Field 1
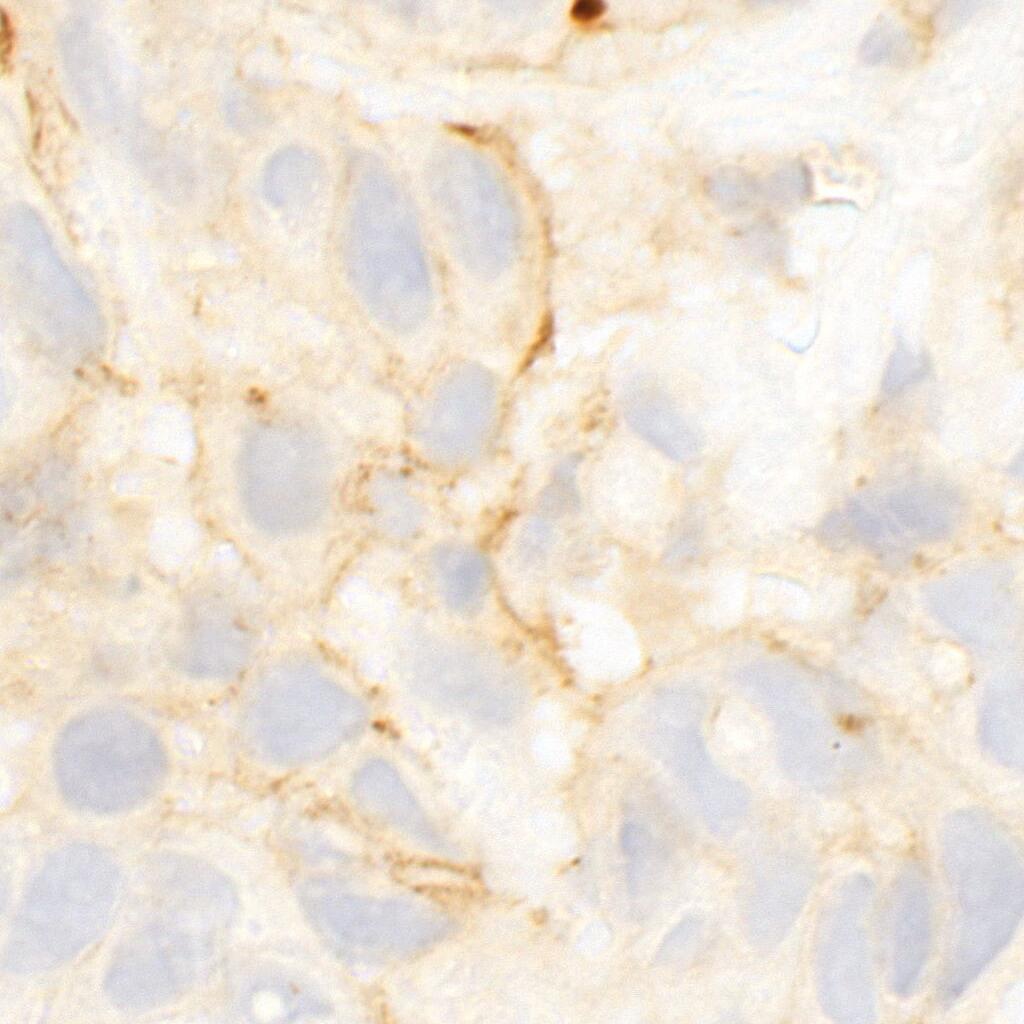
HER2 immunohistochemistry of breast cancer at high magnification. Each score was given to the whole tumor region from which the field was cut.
HER2 score of the region: 1+ (negative).
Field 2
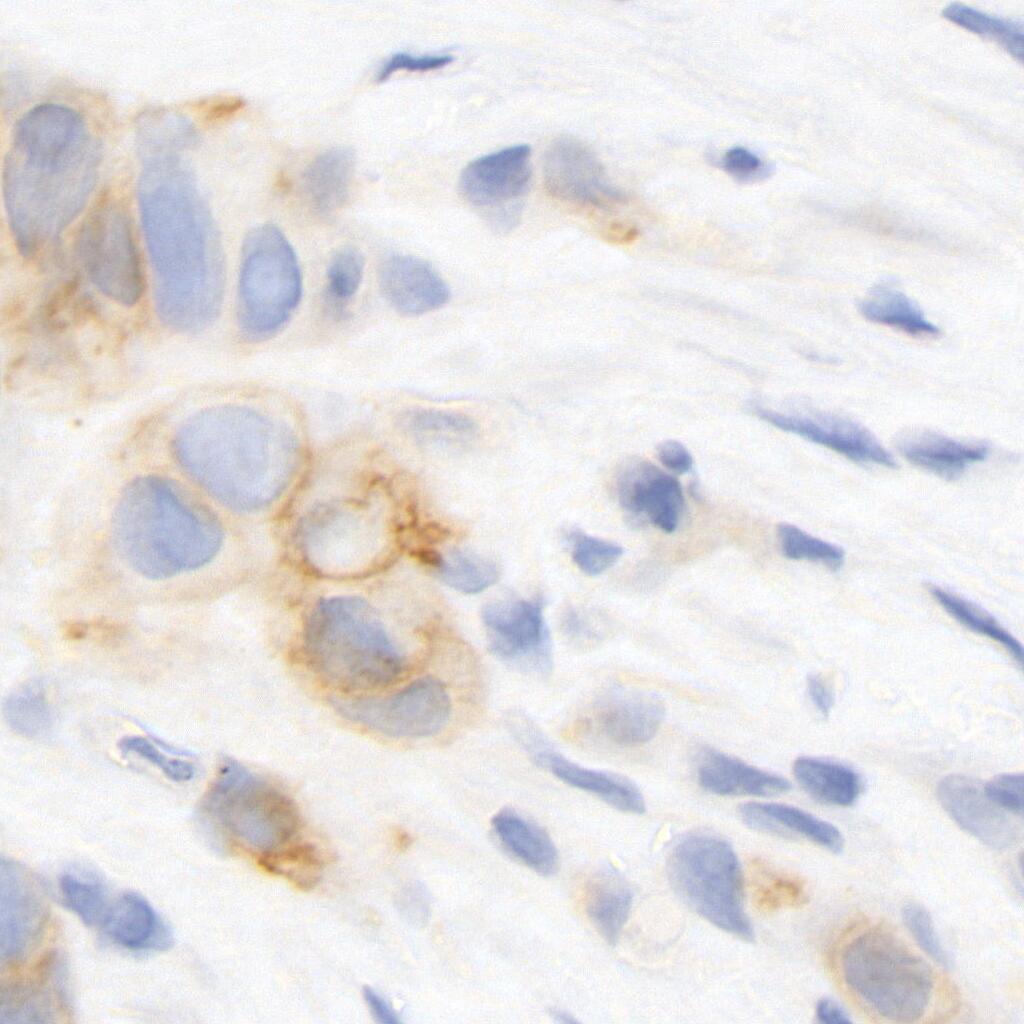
The region scores 1+, a score defined as faint or weak, incomplete membrane staining. The result is negative.
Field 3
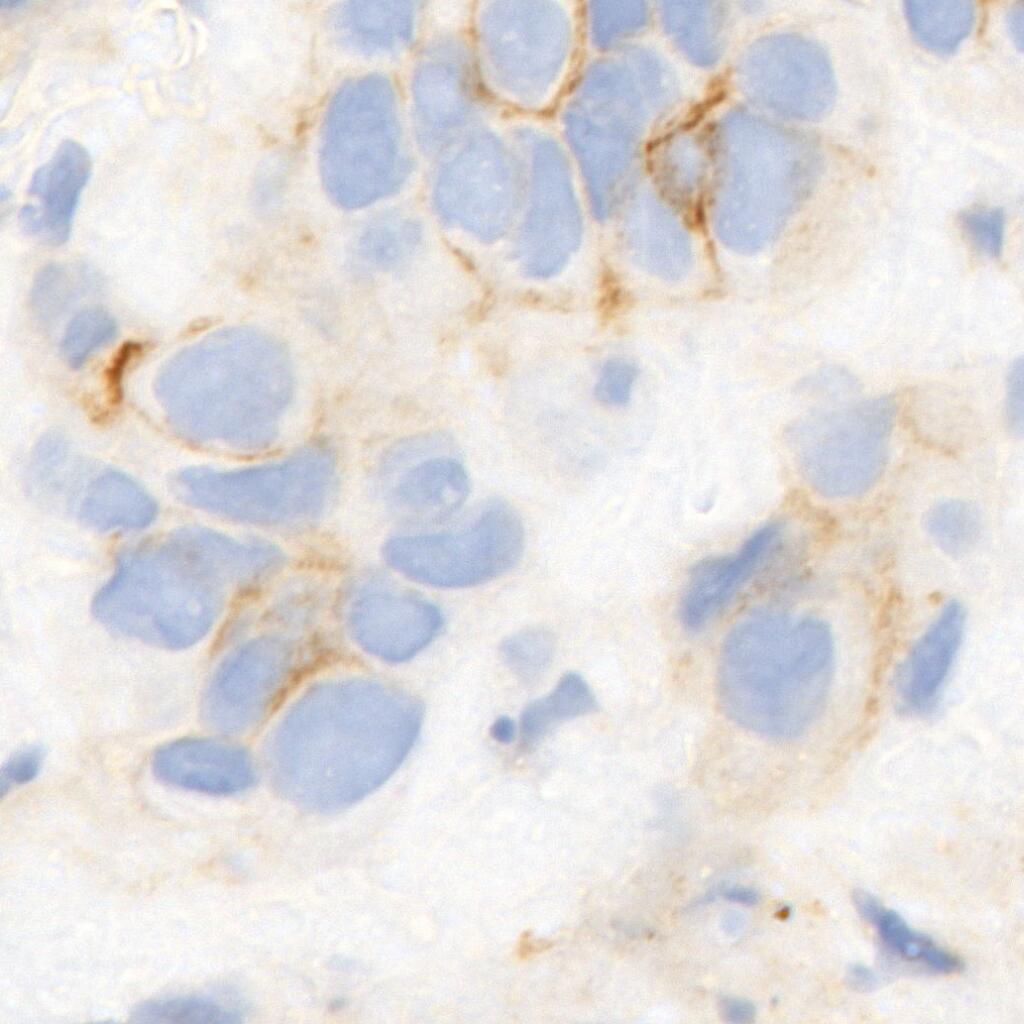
The region scores 1+, a score defined as faint or weak, incomplete membrane staining. The result is negative.